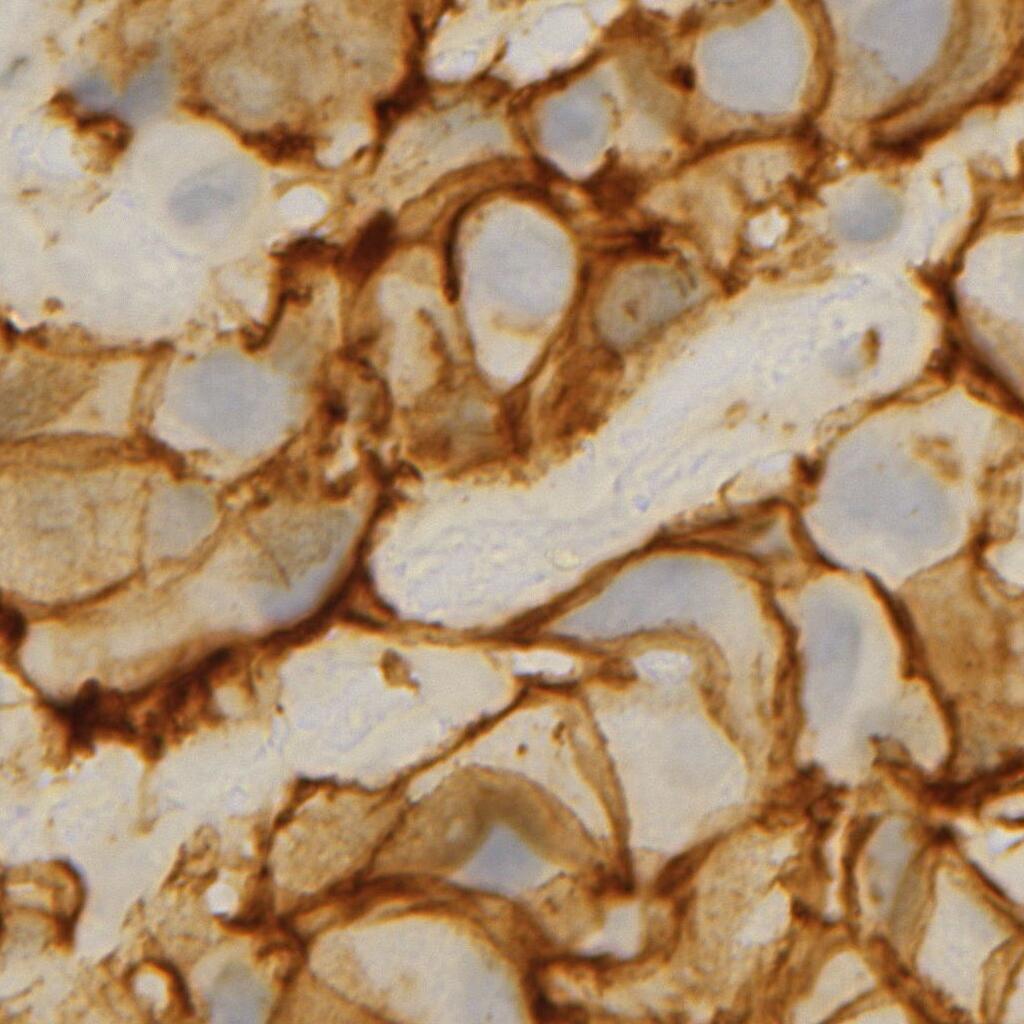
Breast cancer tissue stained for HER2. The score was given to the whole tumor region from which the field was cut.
HER2 score of the region: 3+
Interpretation: positive